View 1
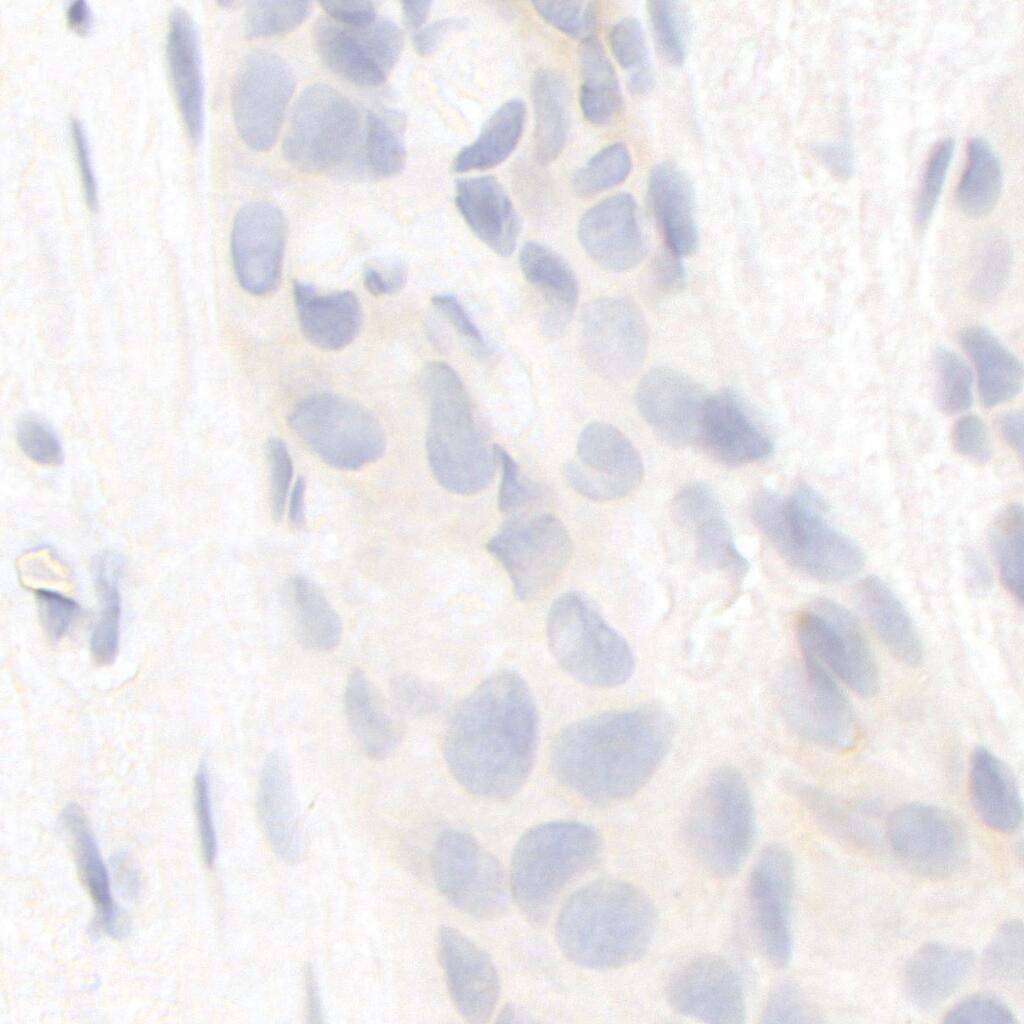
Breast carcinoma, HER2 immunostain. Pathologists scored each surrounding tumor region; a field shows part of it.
IHC score of the tumor region: 0
Interpretation: negative
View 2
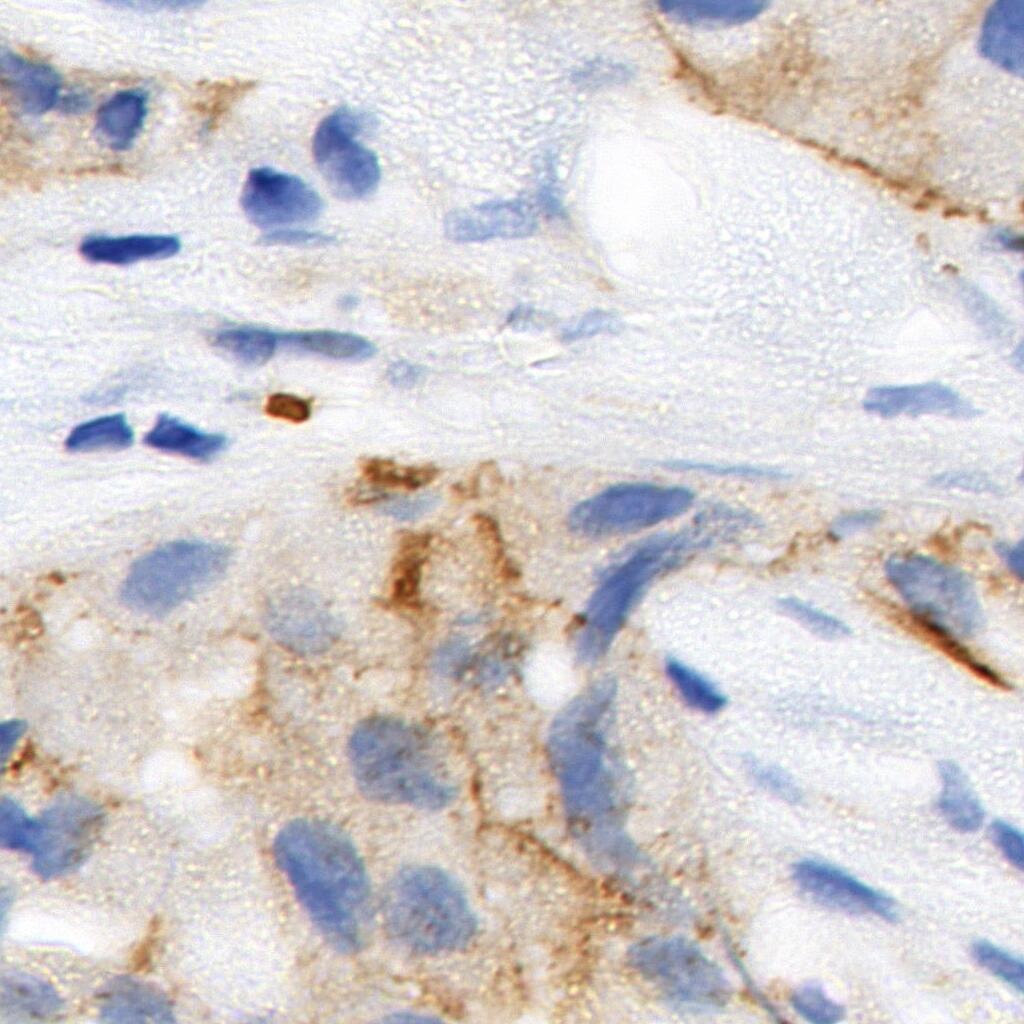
Region's HER2 IHC score: 2+
Interpretation: equivocal
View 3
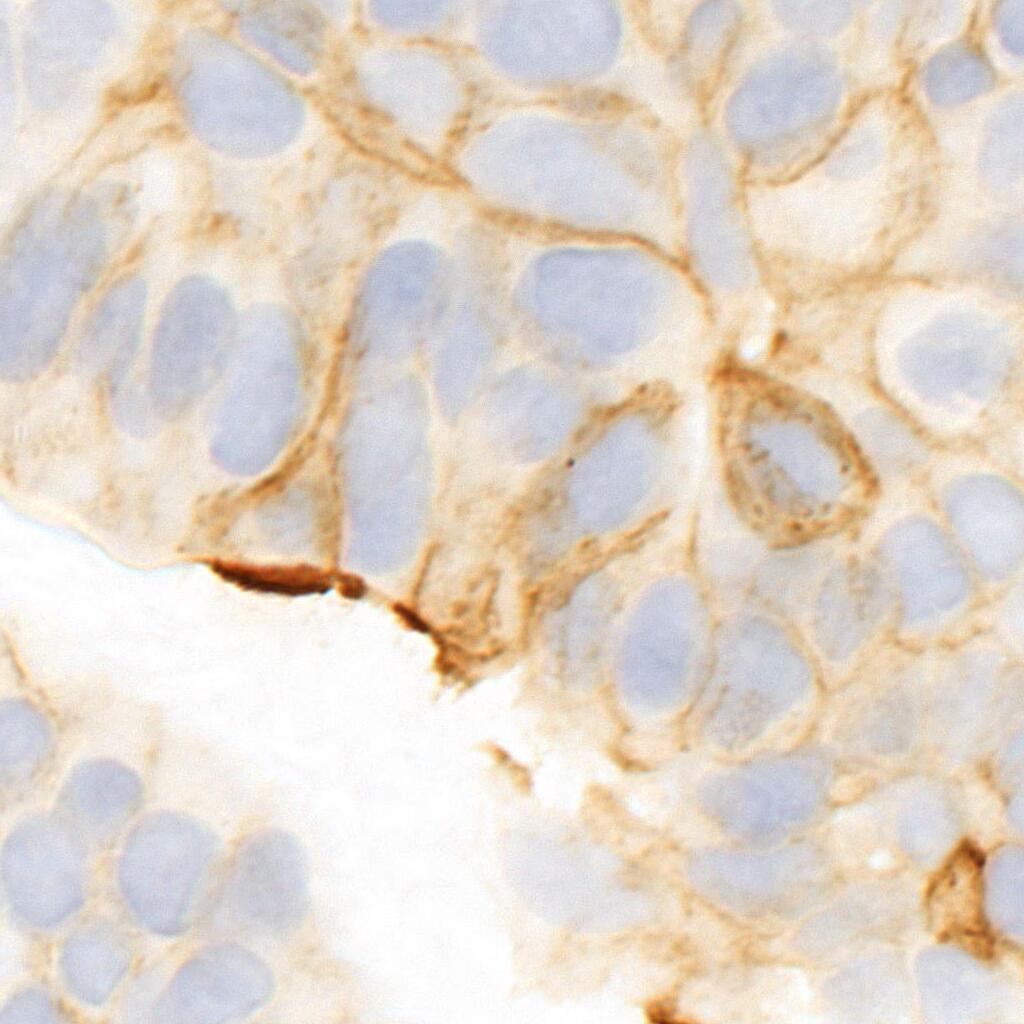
Region's HER2 IHC score: 1+
Interpretation: negative